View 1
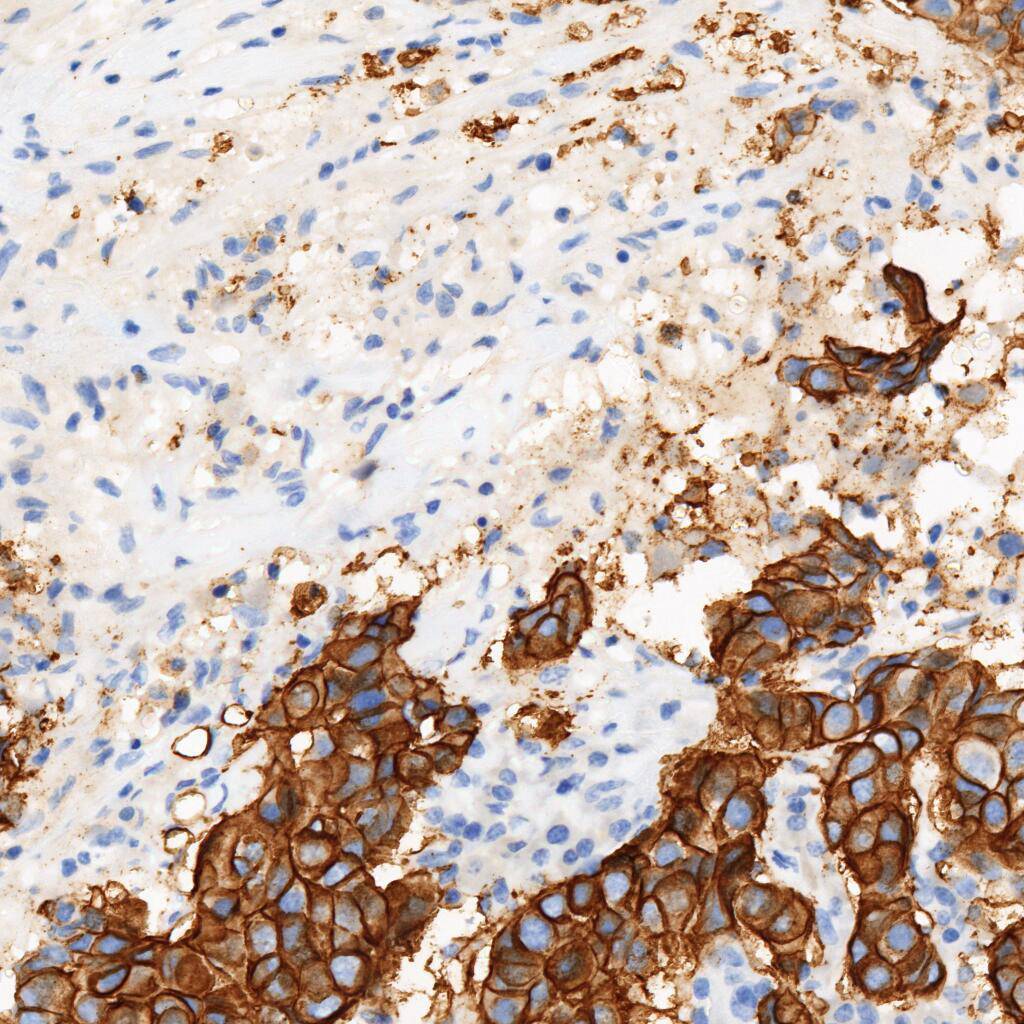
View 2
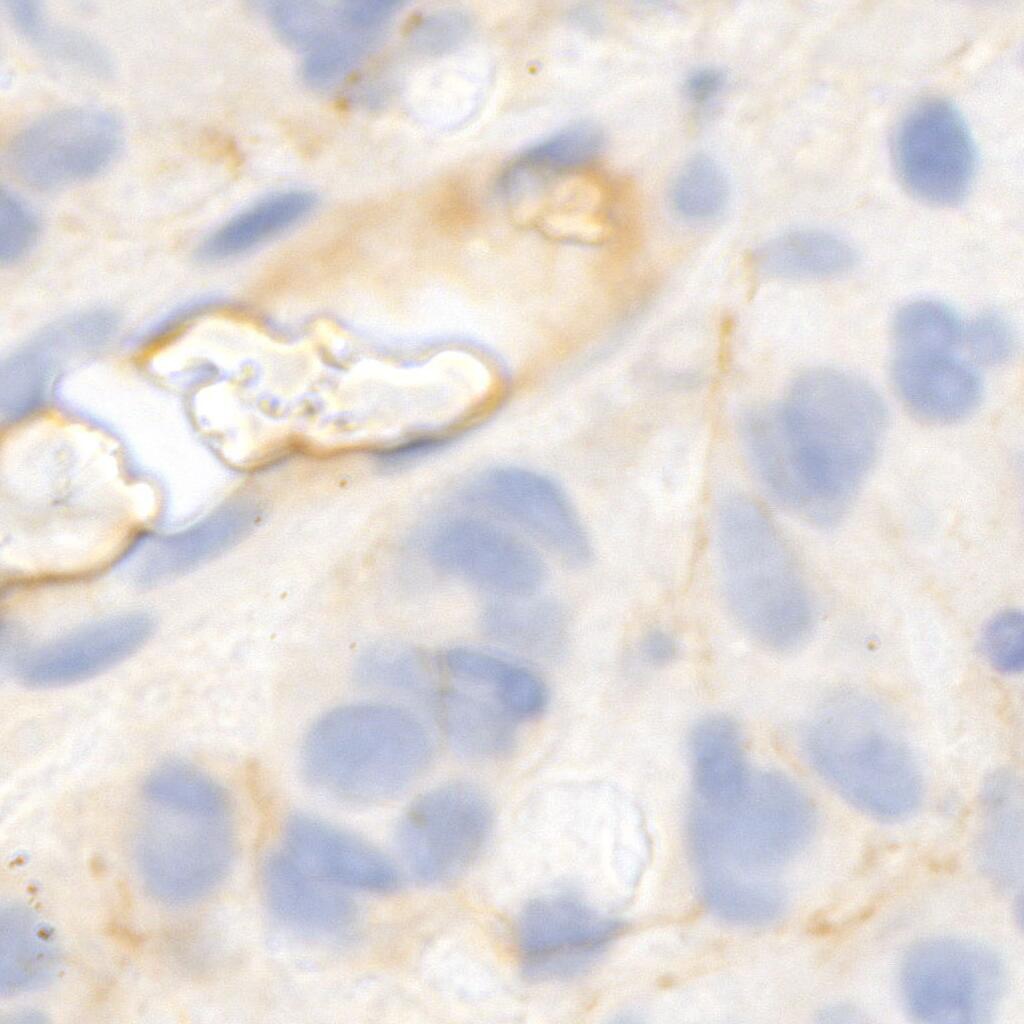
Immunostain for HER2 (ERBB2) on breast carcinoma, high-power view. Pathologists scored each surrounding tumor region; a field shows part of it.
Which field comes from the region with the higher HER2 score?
The region of View 1 (3+) scores higher than the region of View 2 (1+).
View 1: positive.
View 2: negative.